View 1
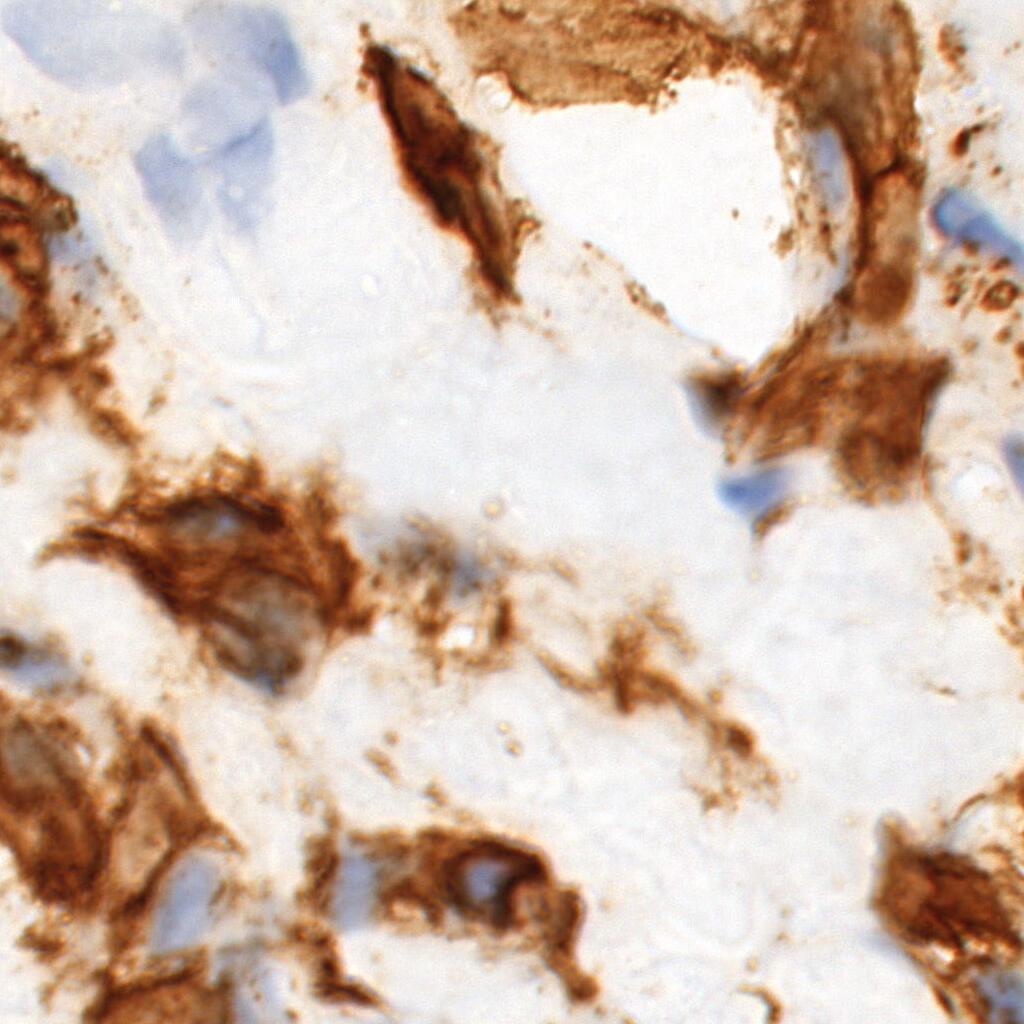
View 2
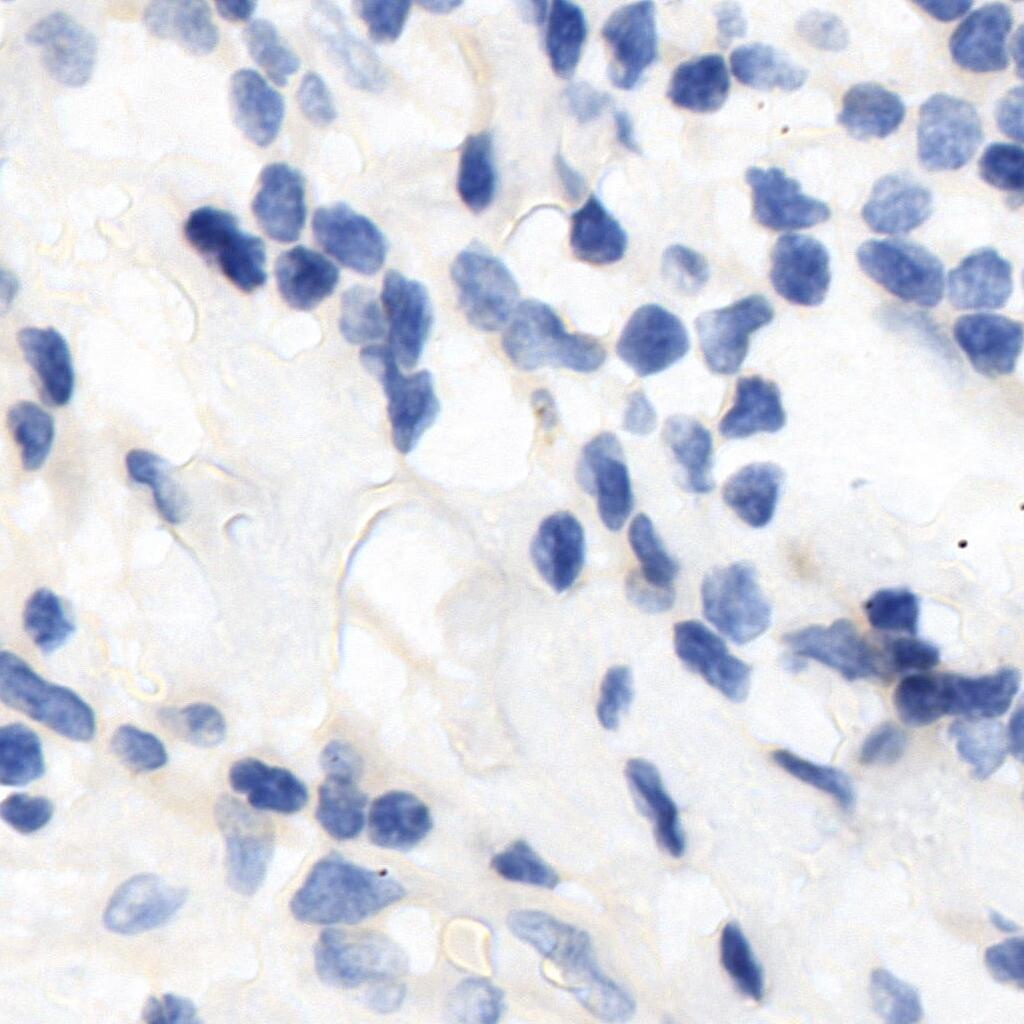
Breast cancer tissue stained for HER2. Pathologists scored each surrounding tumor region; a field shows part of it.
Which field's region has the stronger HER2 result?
The region of View 1 (3+) scores higher than the region of View 2 (0).
View 1: positive.
View 2: negative.